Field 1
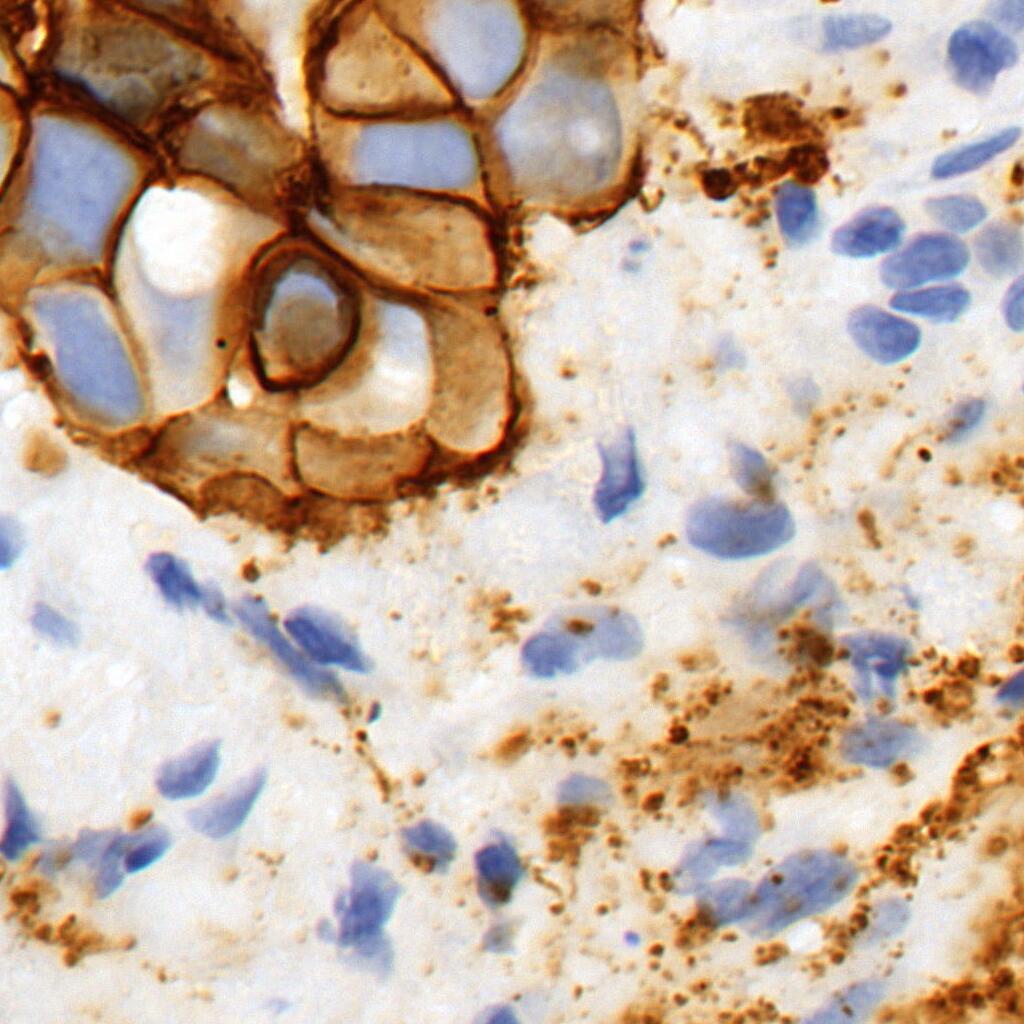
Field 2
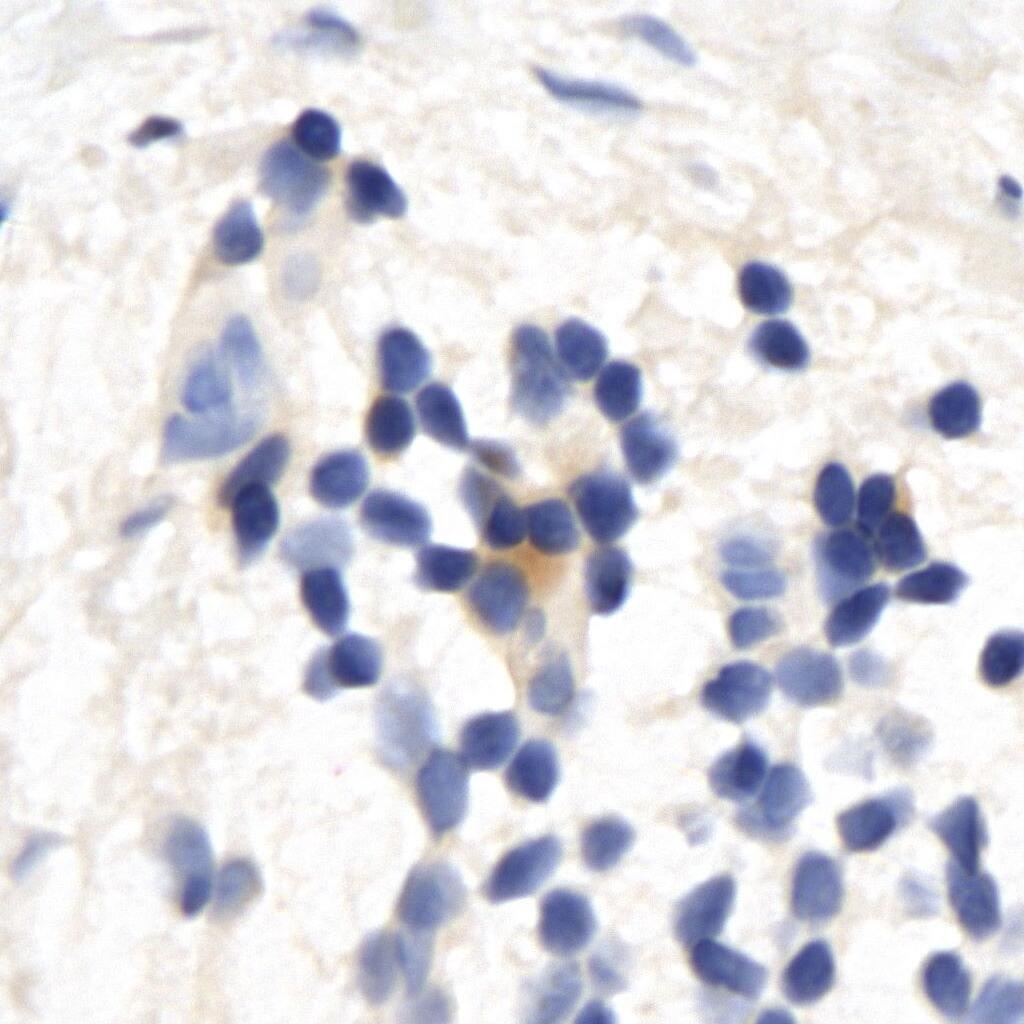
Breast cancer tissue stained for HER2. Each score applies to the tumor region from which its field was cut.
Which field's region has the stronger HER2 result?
The region of Field 1 (3+) scores higher than the region of Field 2 (0).
Field 1: positive.
Field 2: negative.